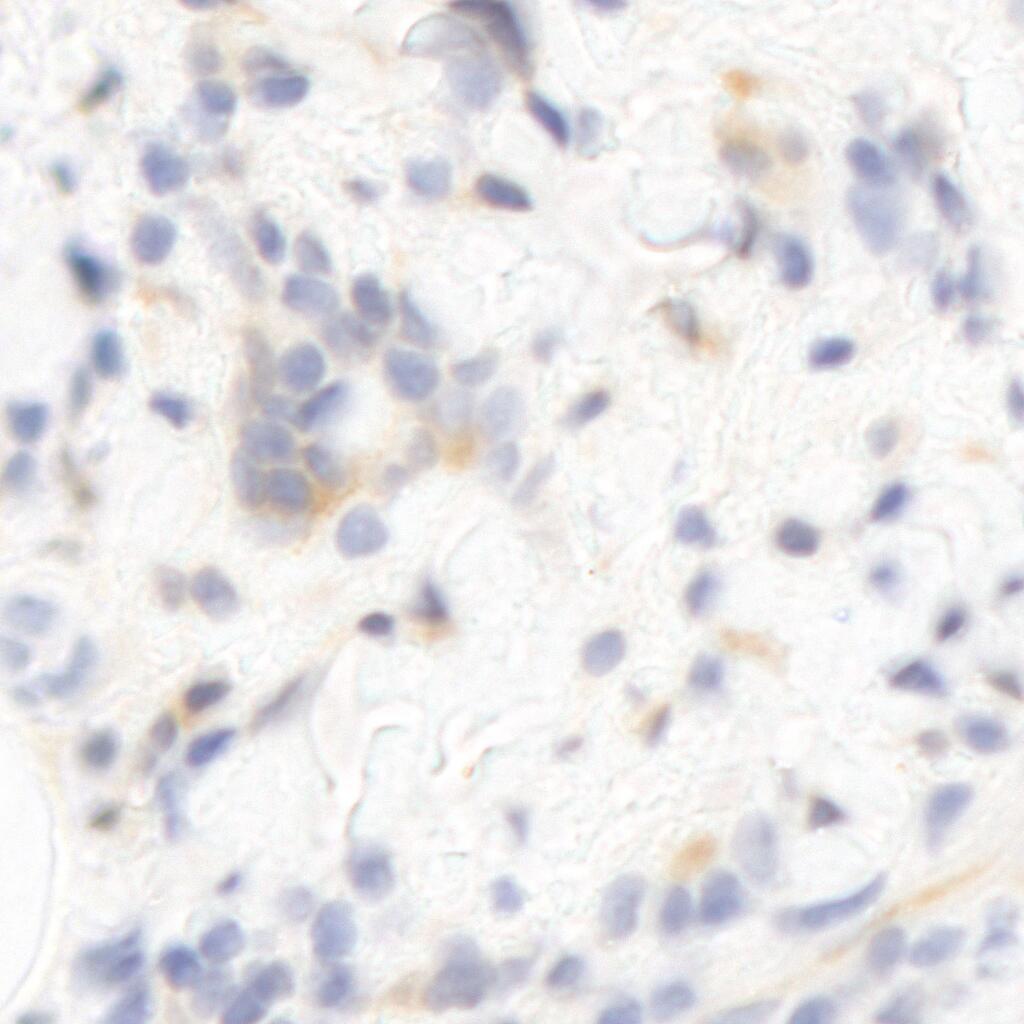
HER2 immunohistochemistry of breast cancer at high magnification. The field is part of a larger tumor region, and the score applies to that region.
HER2 score of the region: 0
Interpretation: negative